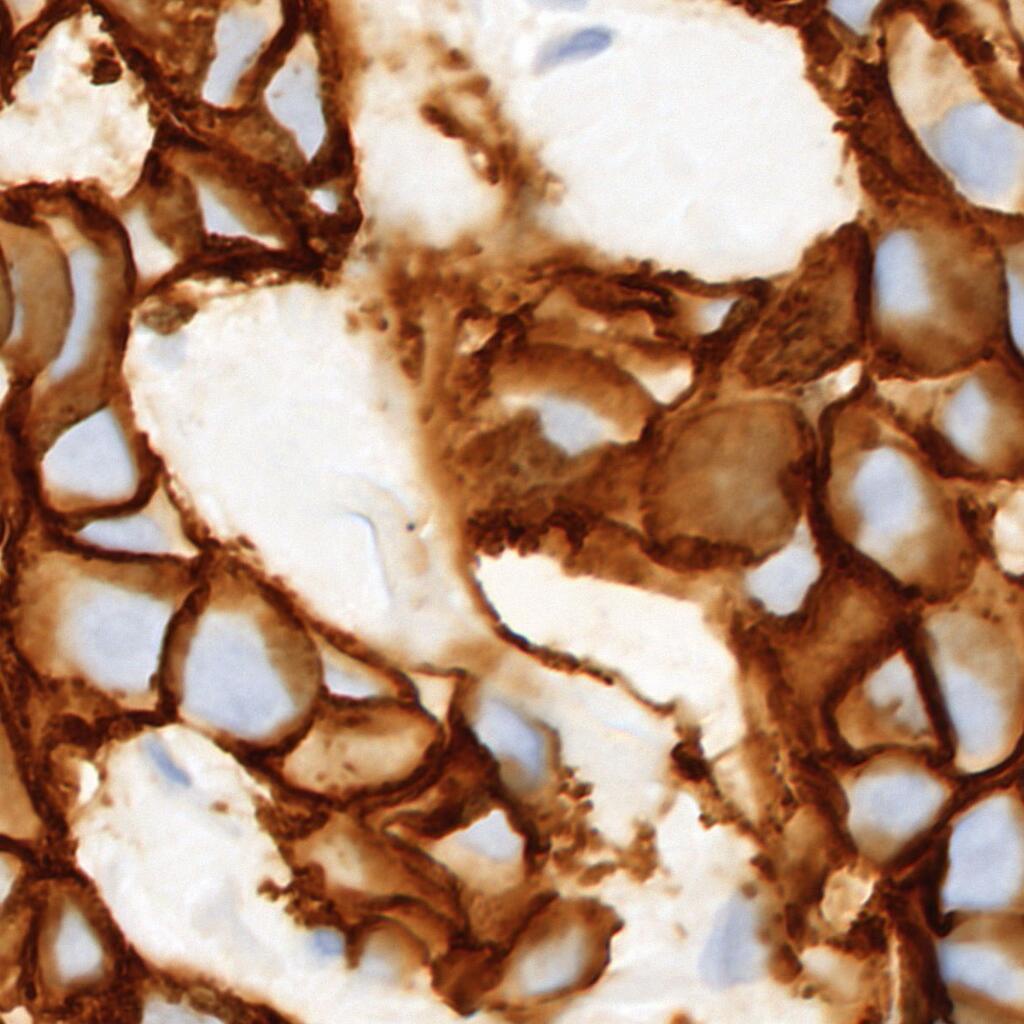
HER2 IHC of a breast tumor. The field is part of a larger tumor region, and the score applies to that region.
Region's HER2 IHC score: 3+, positive.